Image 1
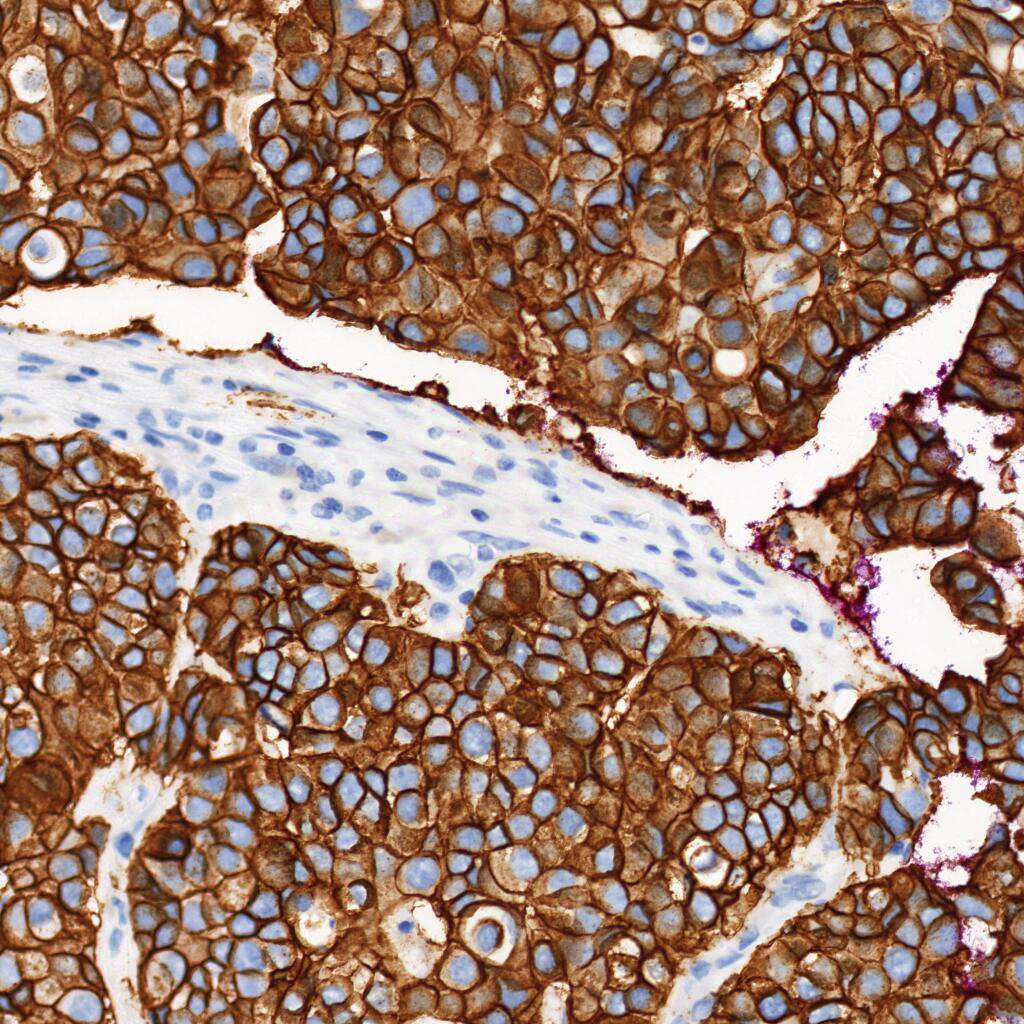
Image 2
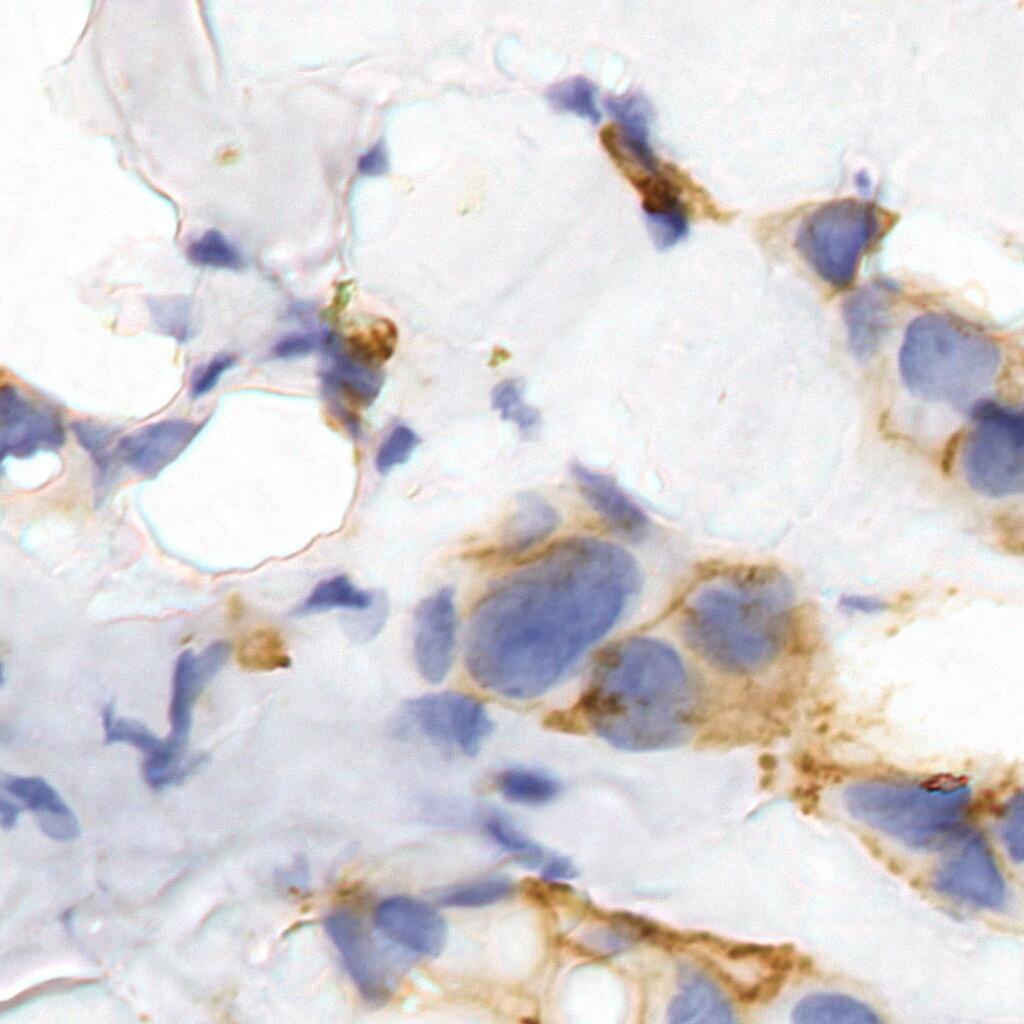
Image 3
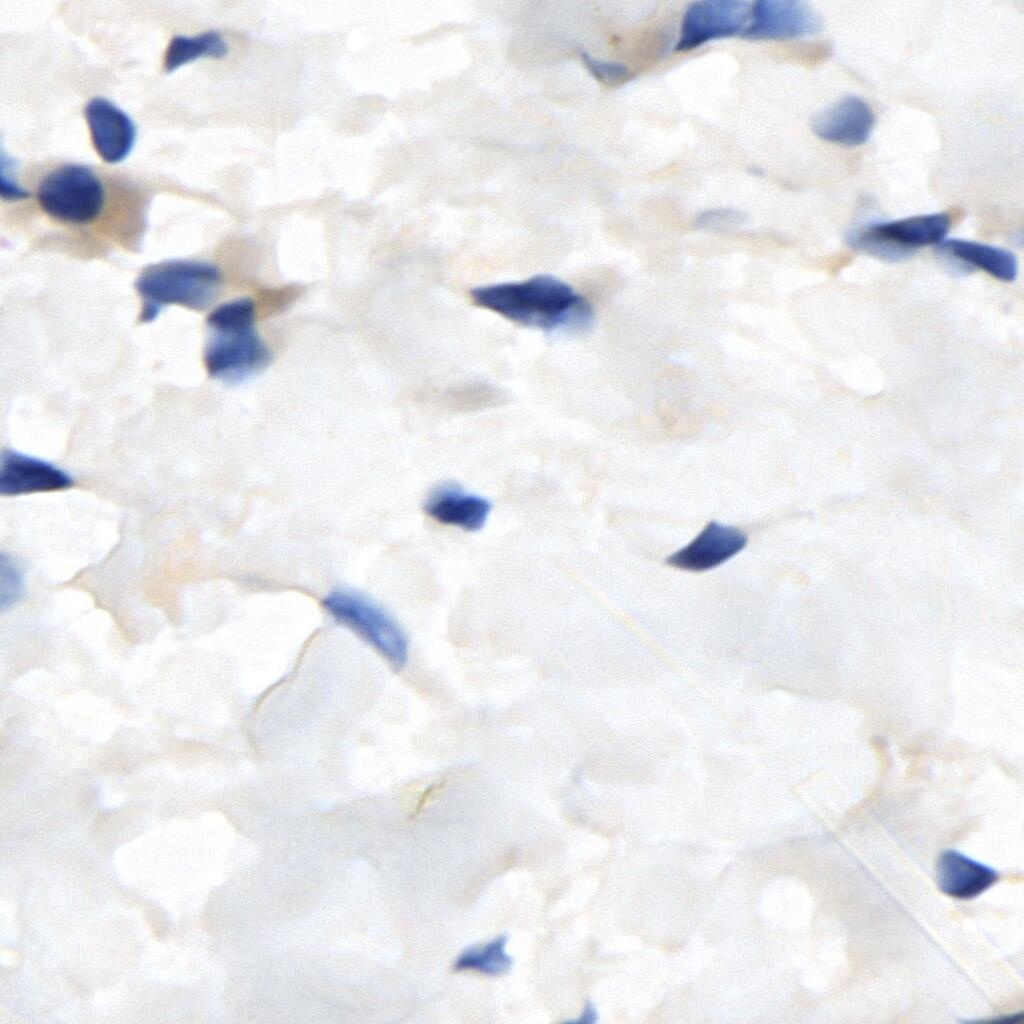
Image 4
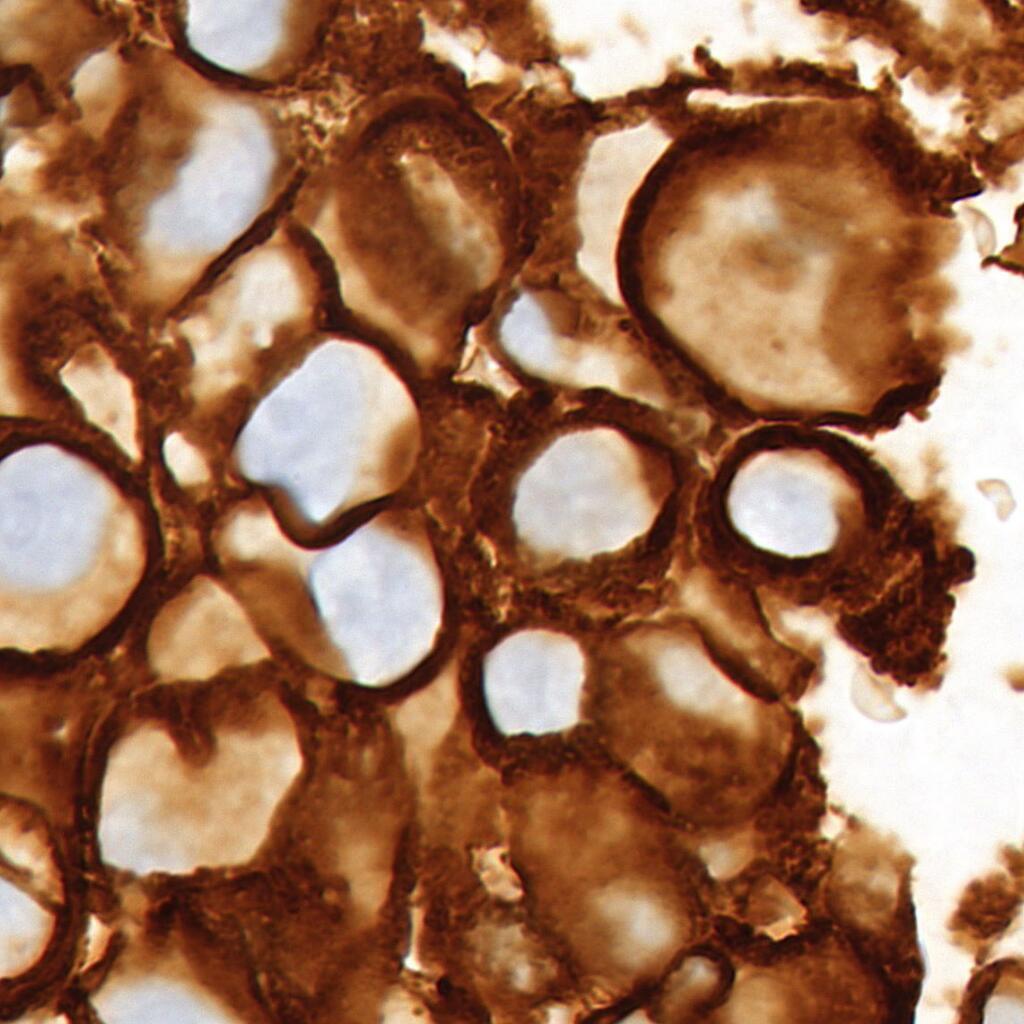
HER2 IHC of a breast tumor.
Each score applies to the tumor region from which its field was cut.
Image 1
IHC score of the tumor region: 3+
Interpretation: positive
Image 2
Region's HER2 IHC score: 1+
Interpretation: negative
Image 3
Region's HER2 IHC score: 0
Interpretation: negative
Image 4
Region's HER2 IHC score: 3+
Interpretation: positive